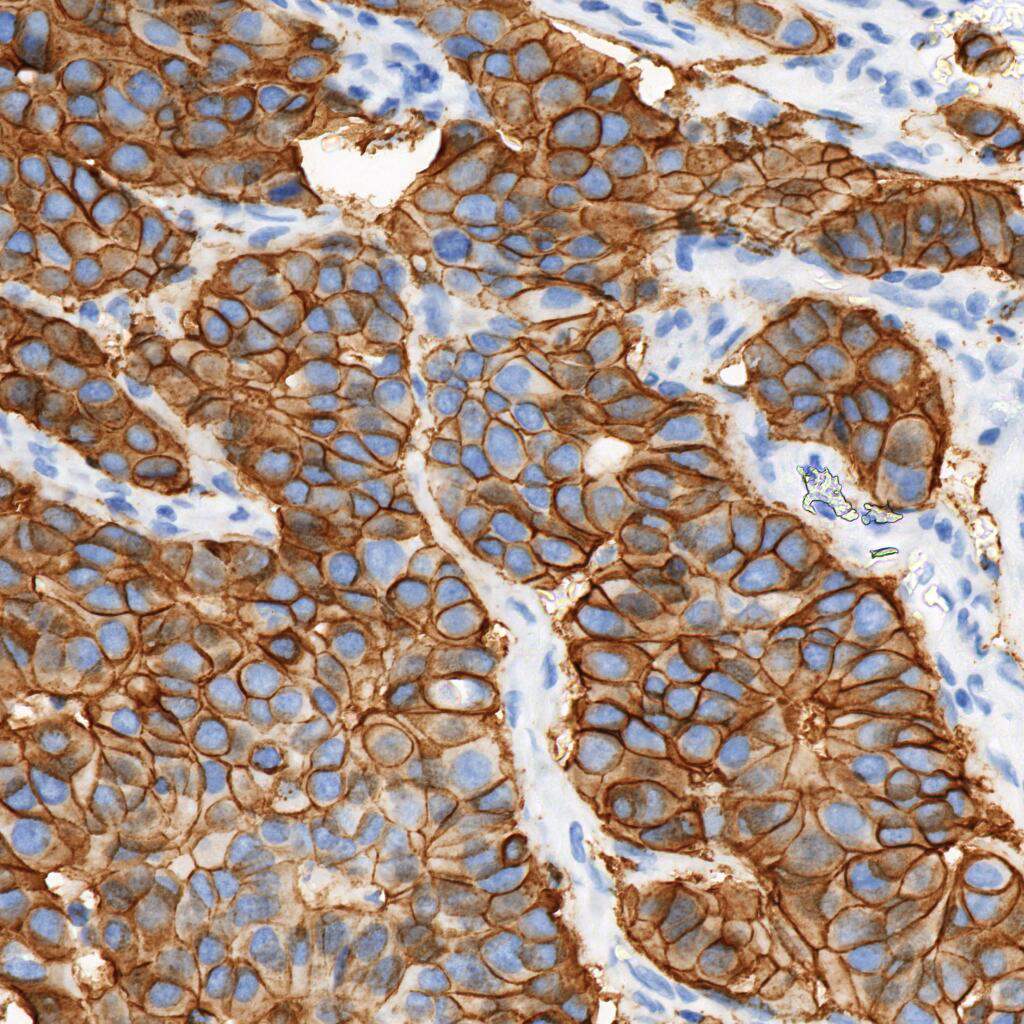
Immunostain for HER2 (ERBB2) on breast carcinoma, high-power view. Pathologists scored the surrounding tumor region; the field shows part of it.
IHC score of the tumor region: 3+
Interpretation: positive